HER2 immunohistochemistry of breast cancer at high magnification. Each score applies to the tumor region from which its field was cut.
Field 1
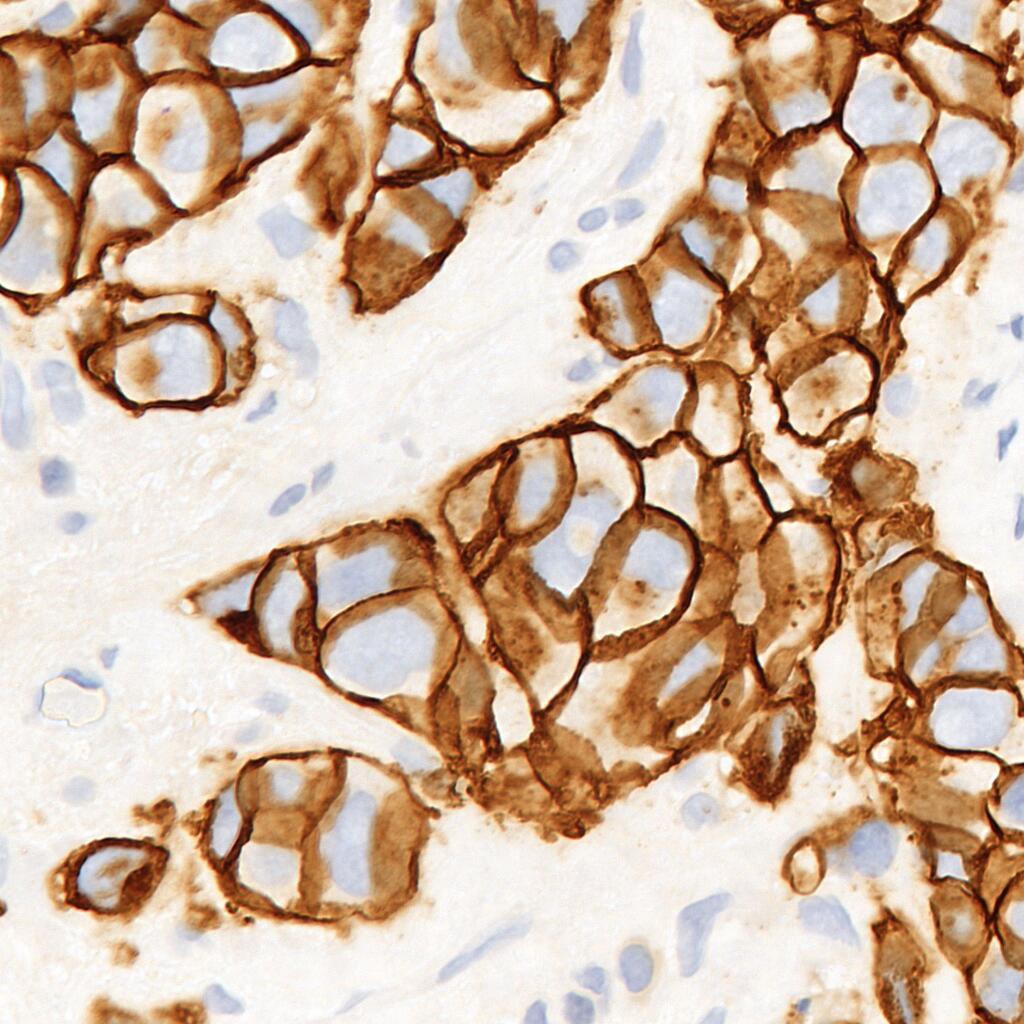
{"region_her2_score": "3+", "interpretation": "positive"}
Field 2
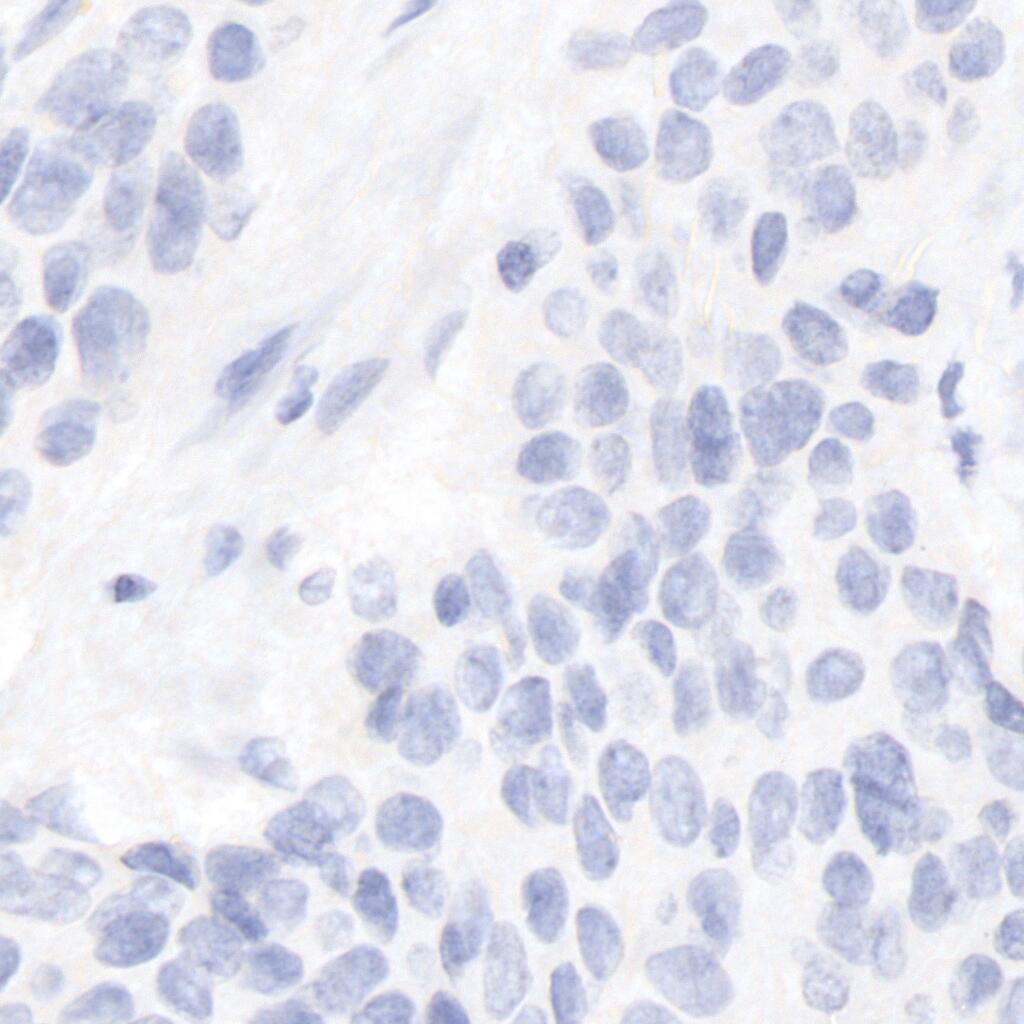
{"region_her2_score": "0", "interpretation": "negative"}
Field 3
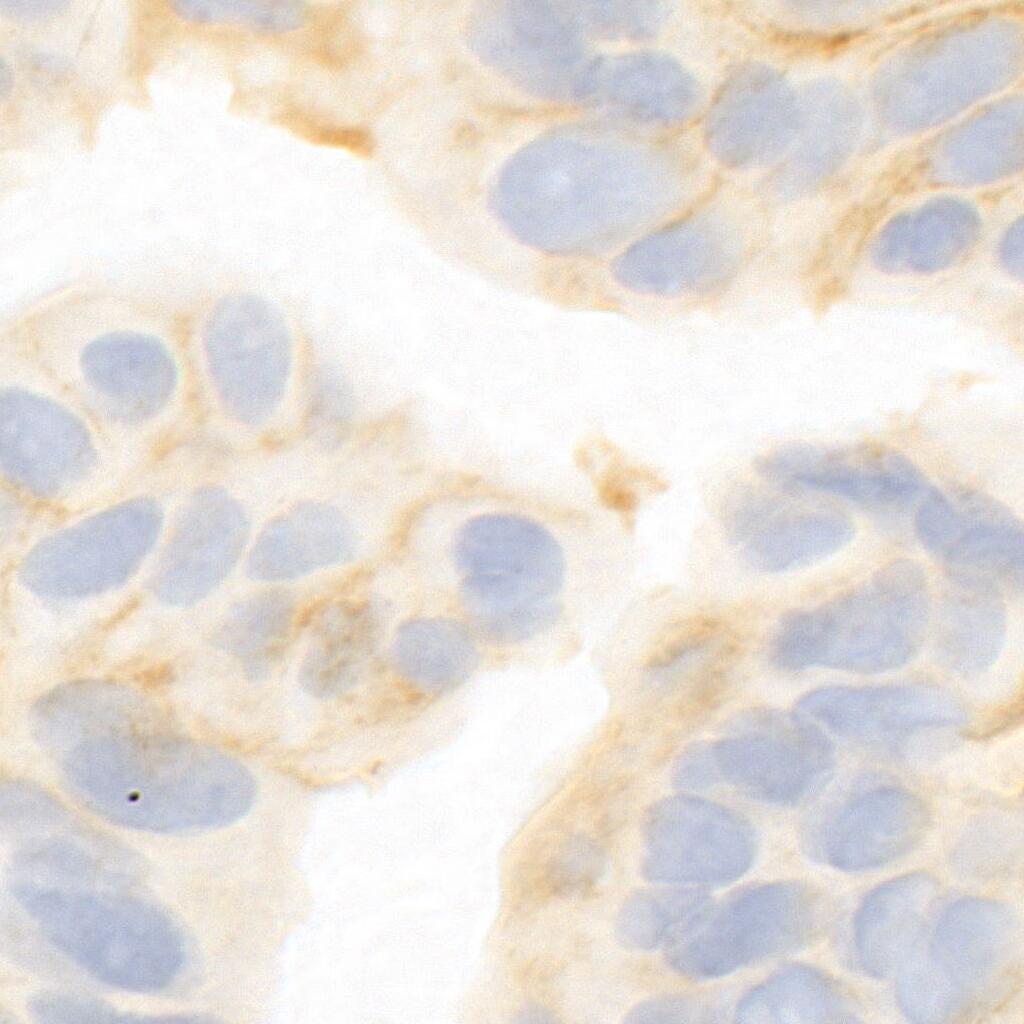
{"region_her2_ihc_score": "1+", "interpretation": "negative"}